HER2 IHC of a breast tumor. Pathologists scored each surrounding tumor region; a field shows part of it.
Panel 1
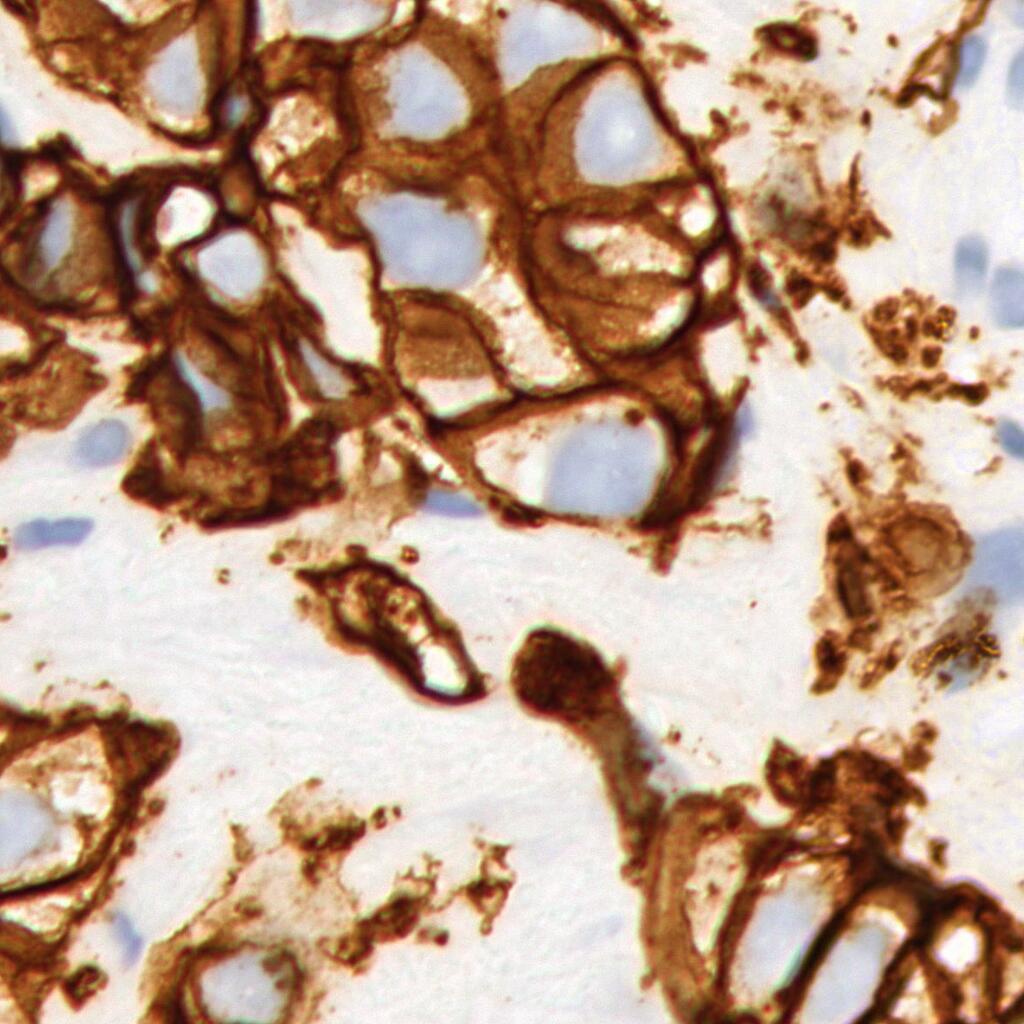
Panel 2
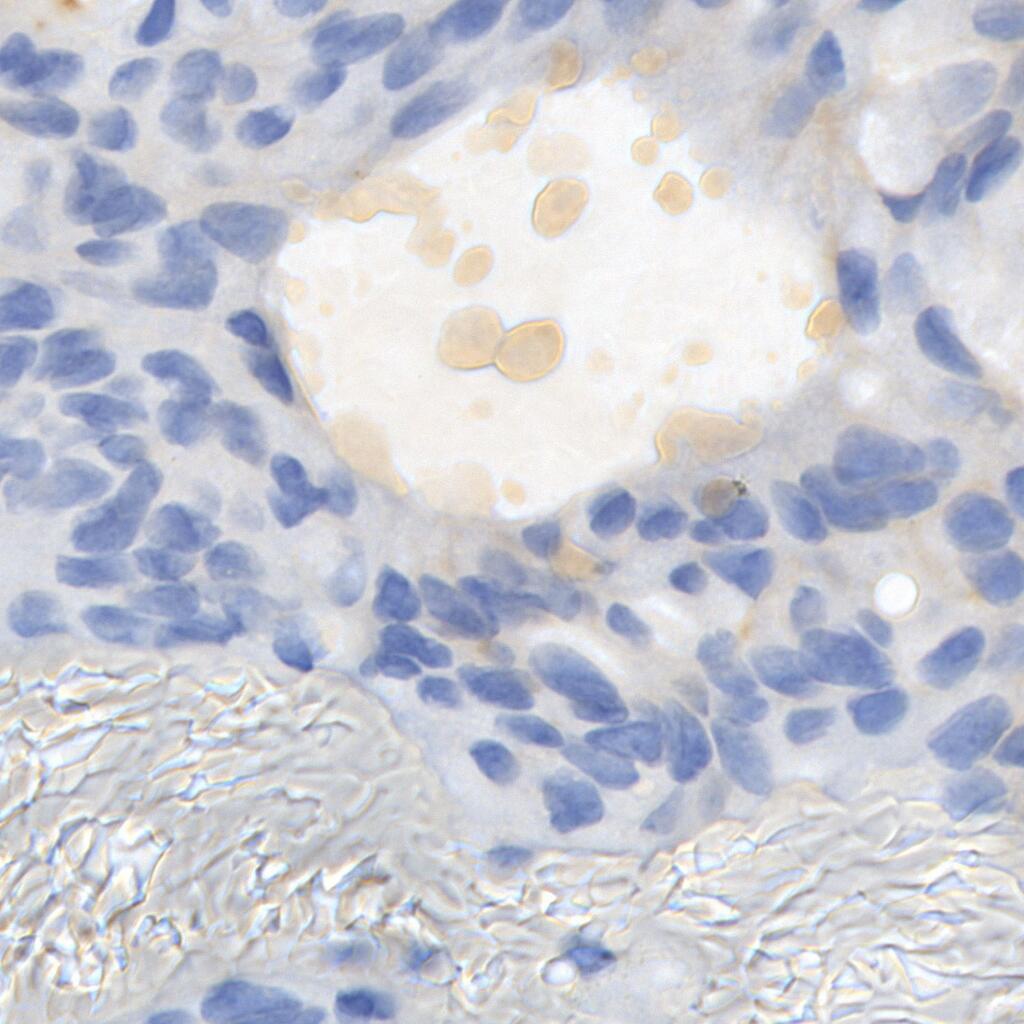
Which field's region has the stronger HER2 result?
The region of Panel 1 (3+) scores higher than the region of Panel 2 (0).
Panel 1: positive.
Panel 2: negative.